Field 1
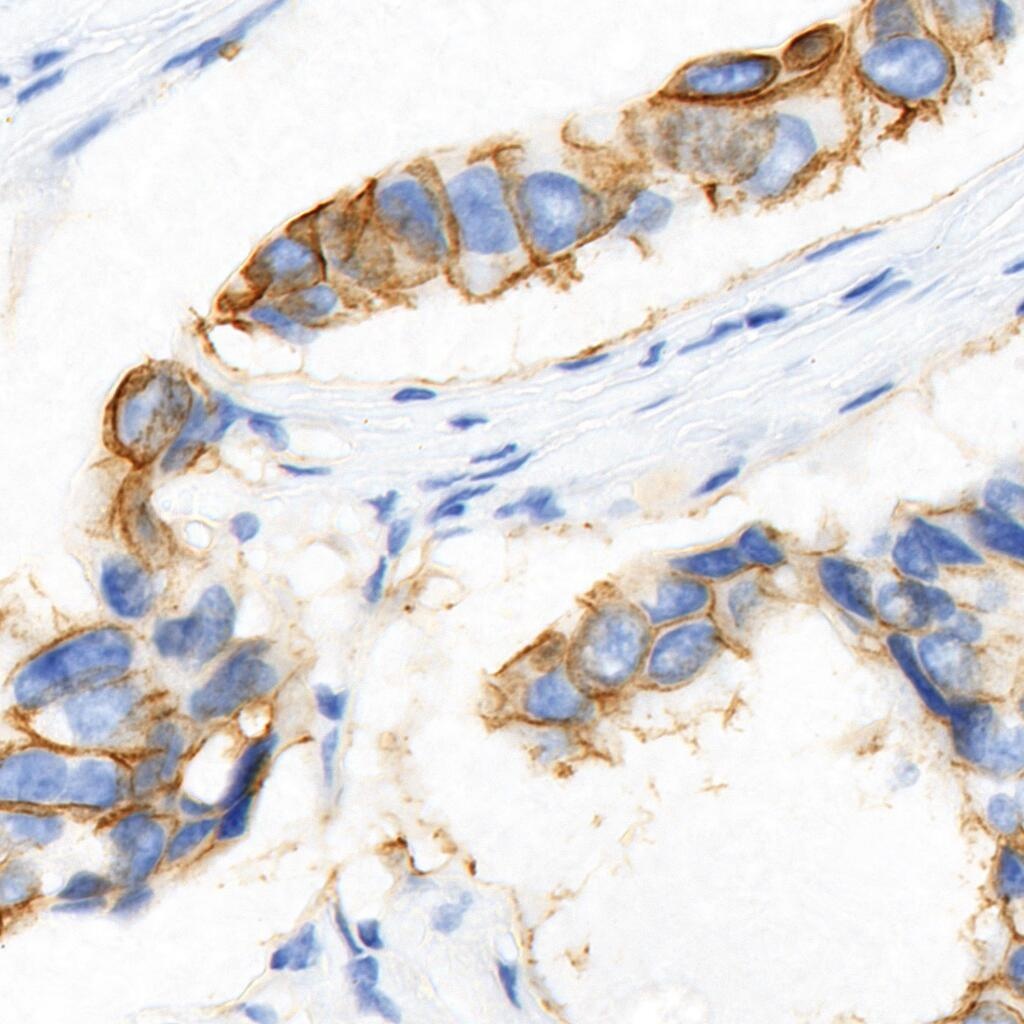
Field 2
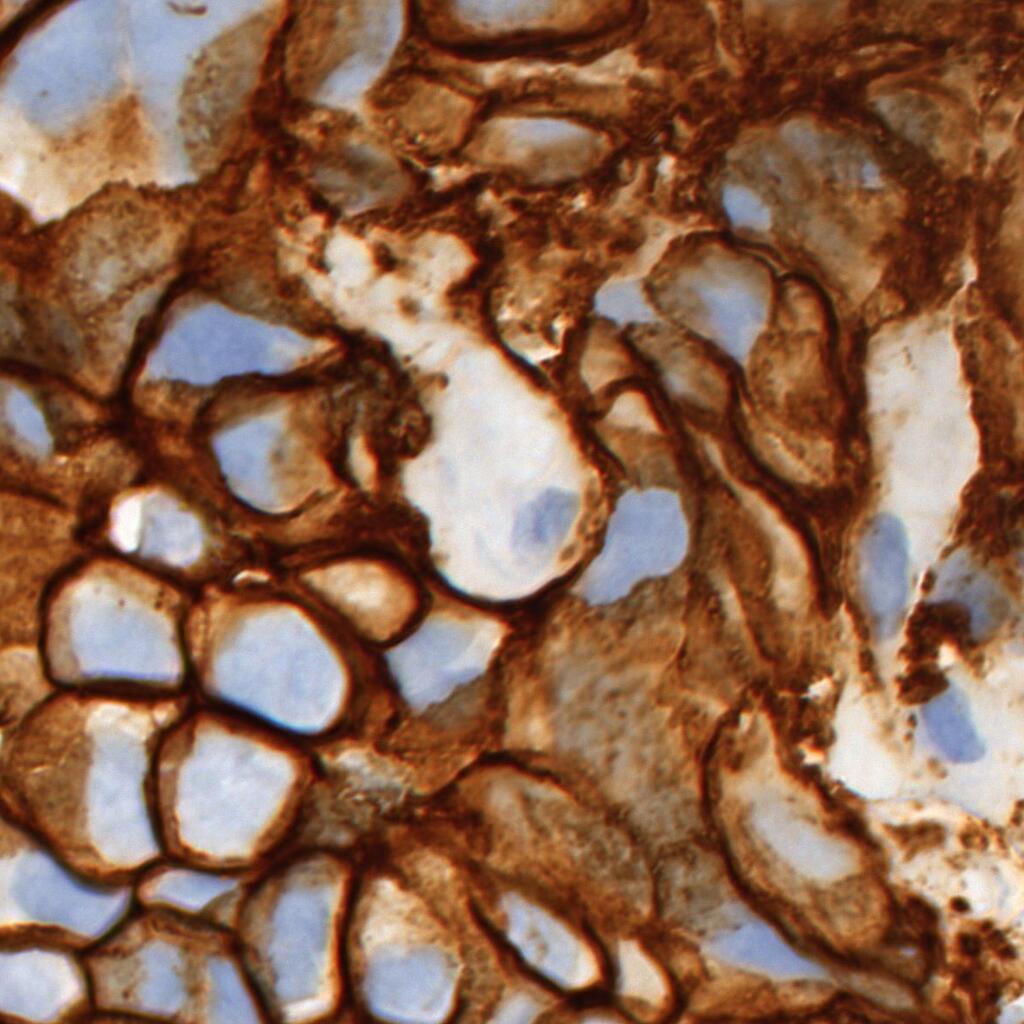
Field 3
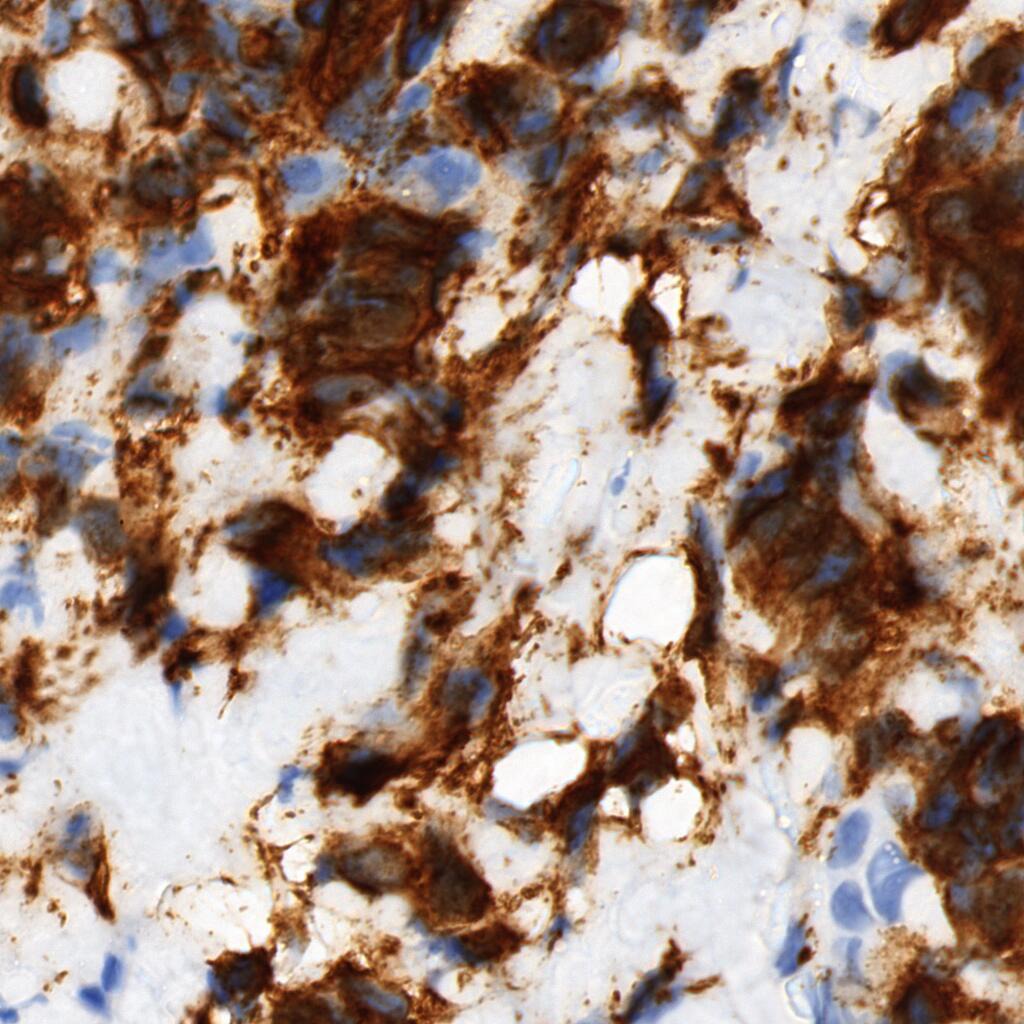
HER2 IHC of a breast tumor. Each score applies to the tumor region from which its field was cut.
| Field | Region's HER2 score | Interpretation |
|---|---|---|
| 1 | 2+ | equivocal |
| 2 | 3+ | positive |
| 3 | 3+ | positive |